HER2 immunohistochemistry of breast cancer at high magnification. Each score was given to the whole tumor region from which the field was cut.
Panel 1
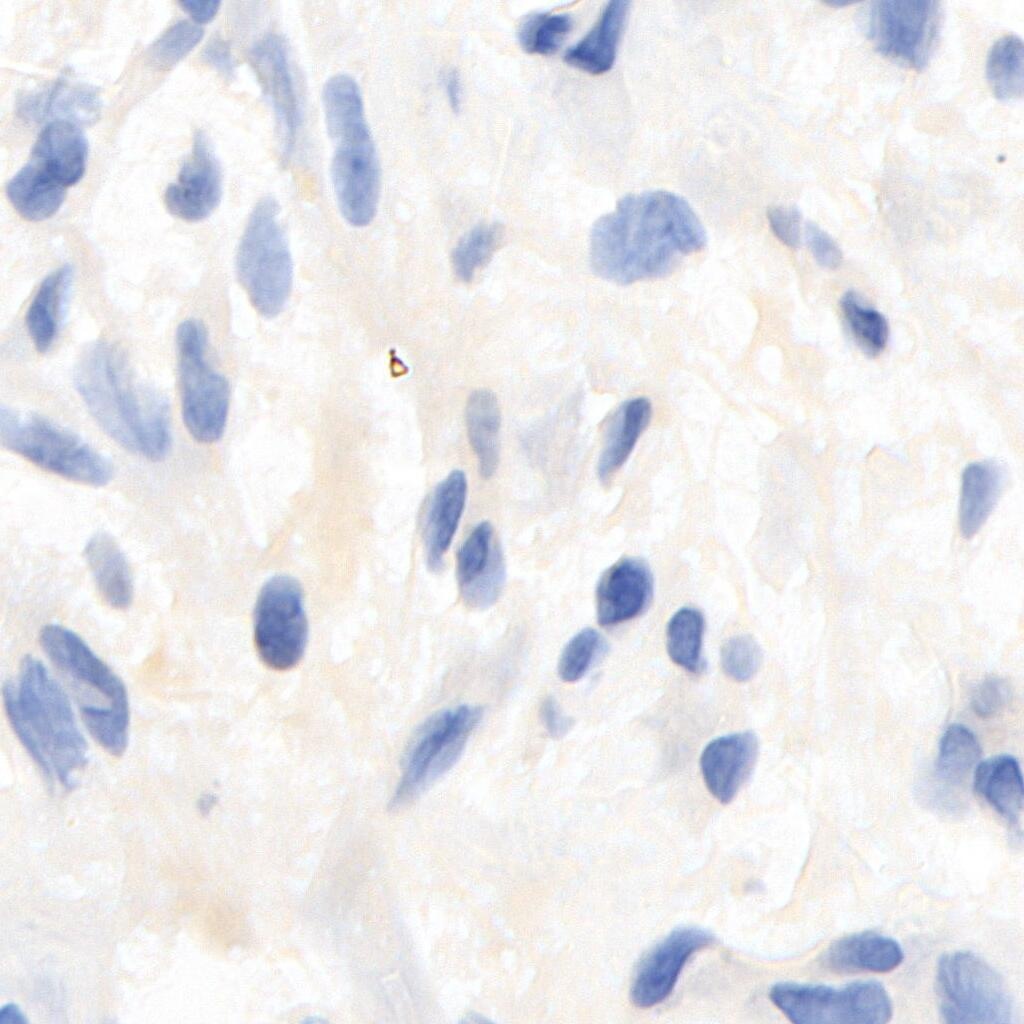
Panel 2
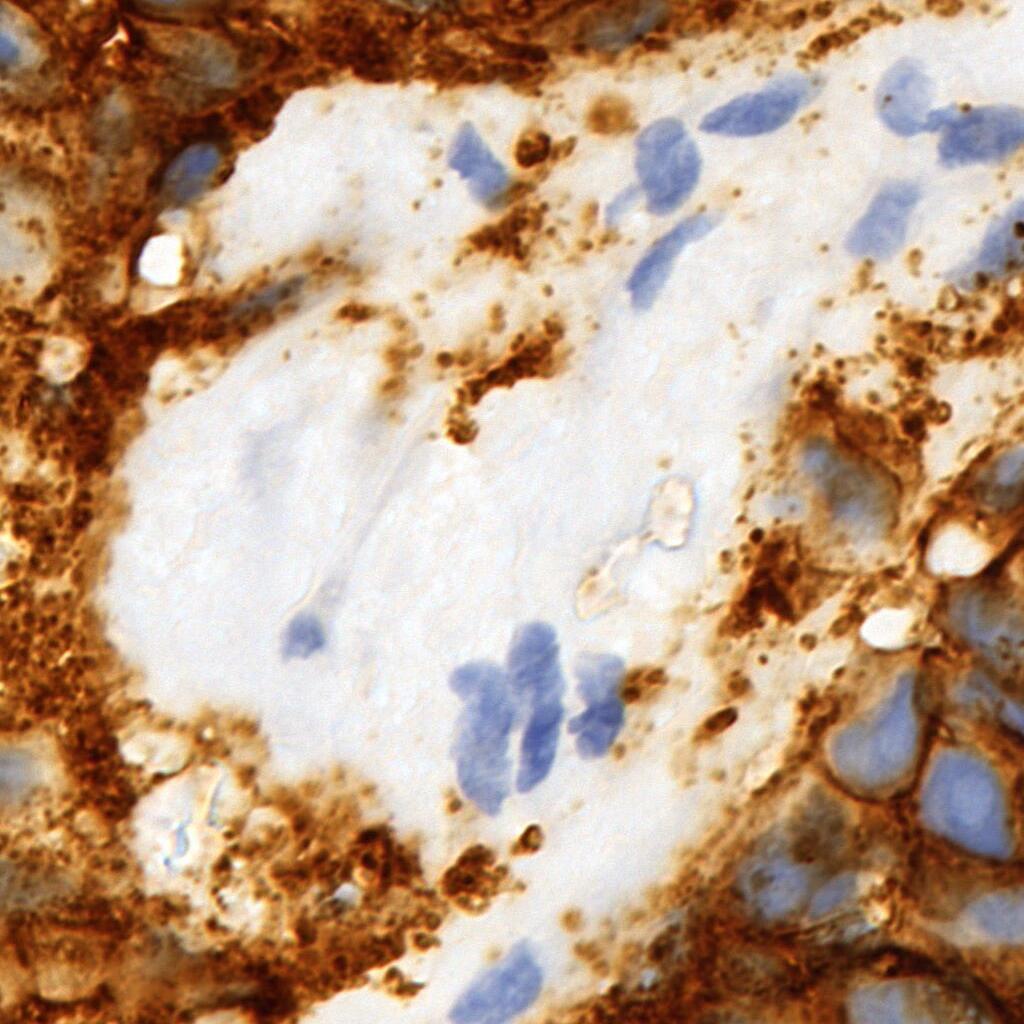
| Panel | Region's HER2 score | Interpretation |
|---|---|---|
| 1 | 0 | negative |
| 2 | 3+ | positive |